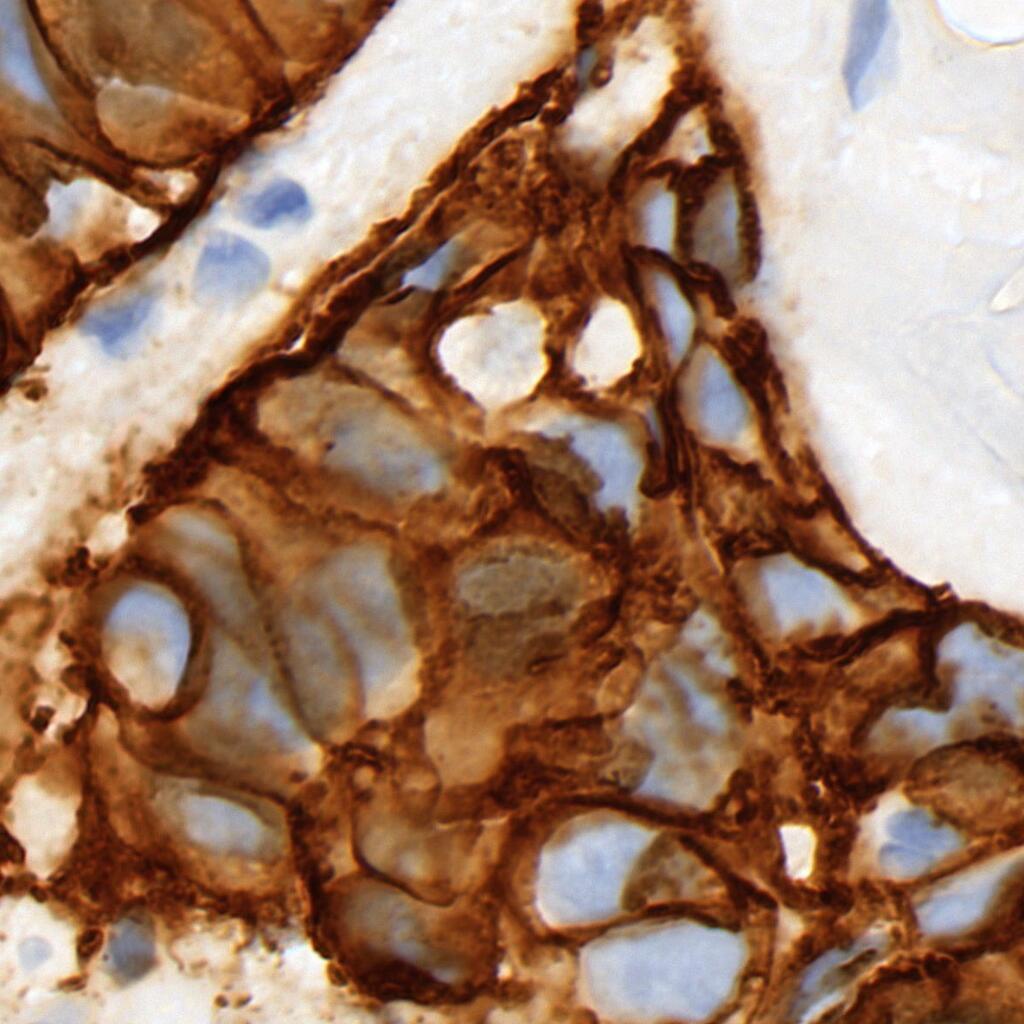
Breast cancer tissue stained for HER2.
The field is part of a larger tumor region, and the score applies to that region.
The region scores 3+, a score defined as intense, complete circumferential membrane staining in over 10% of tumor cells. The result is positive.